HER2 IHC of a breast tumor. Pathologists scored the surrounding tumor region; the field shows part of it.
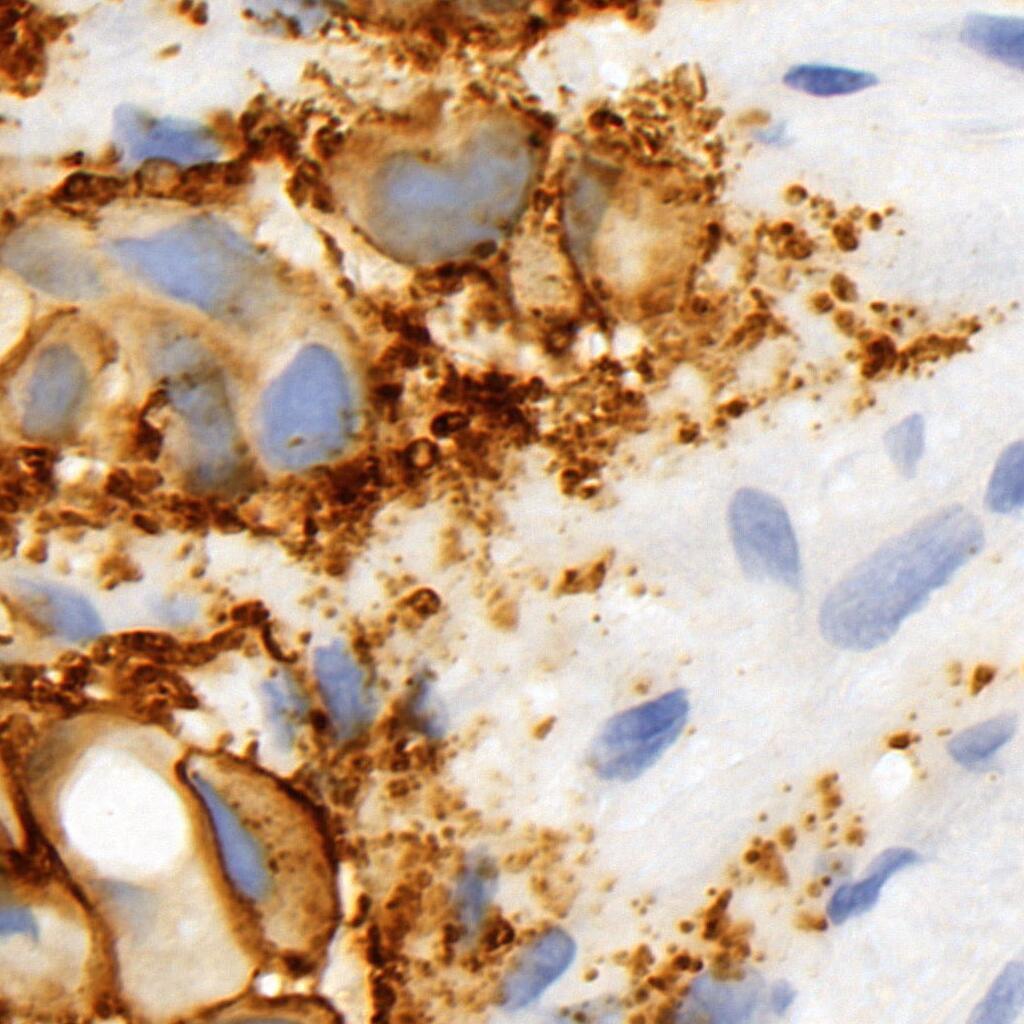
Region's HER2 IHC score: 3+, positive. One field does not decide a patient's score, which is read over all tumor cells in the specimen.